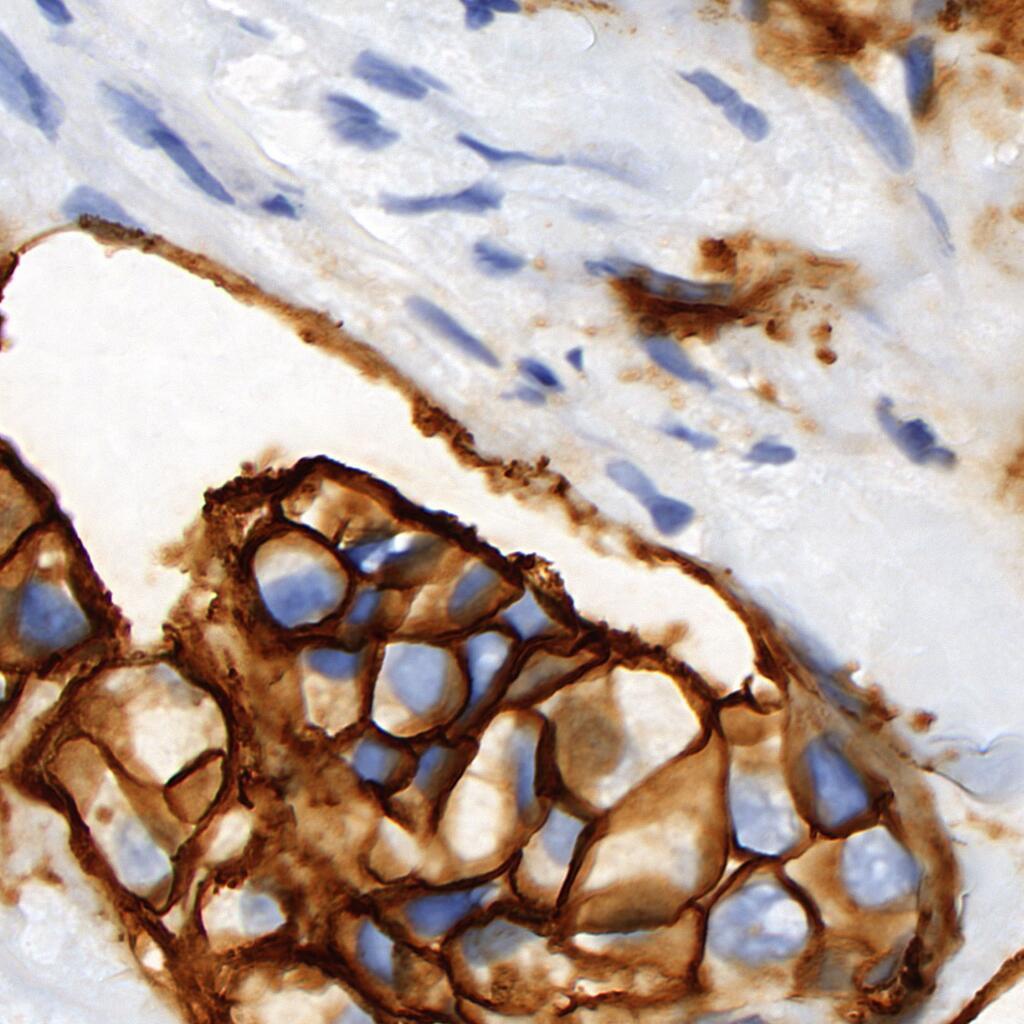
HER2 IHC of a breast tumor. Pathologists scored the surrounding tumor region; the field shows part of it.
The region scores 3+, a score defined as intense, complete circumferential membrane staining in over 10% of tumor cells. The result is positive.